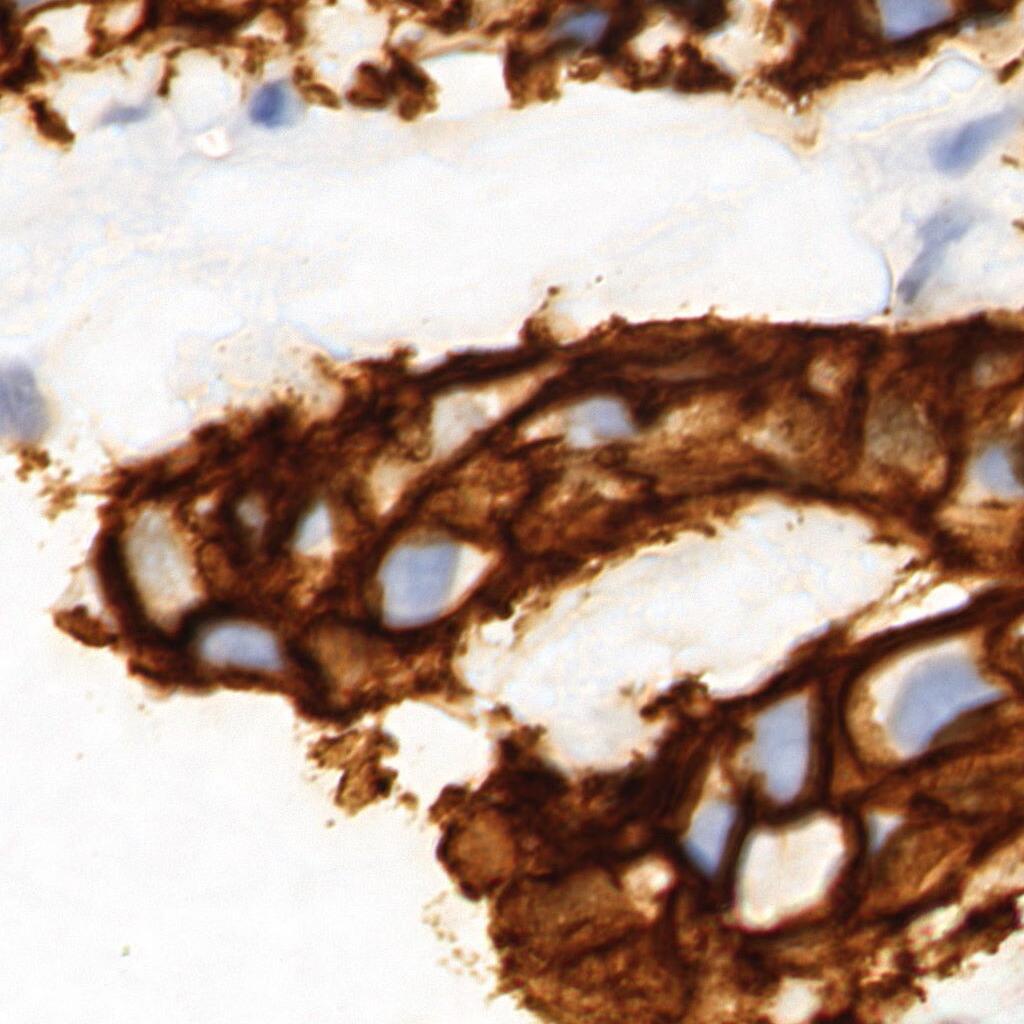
HER2 IHC of a breast tumor.
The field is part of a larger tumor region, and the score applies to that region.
HER2 score of the region: 3+
Interpretation: positive